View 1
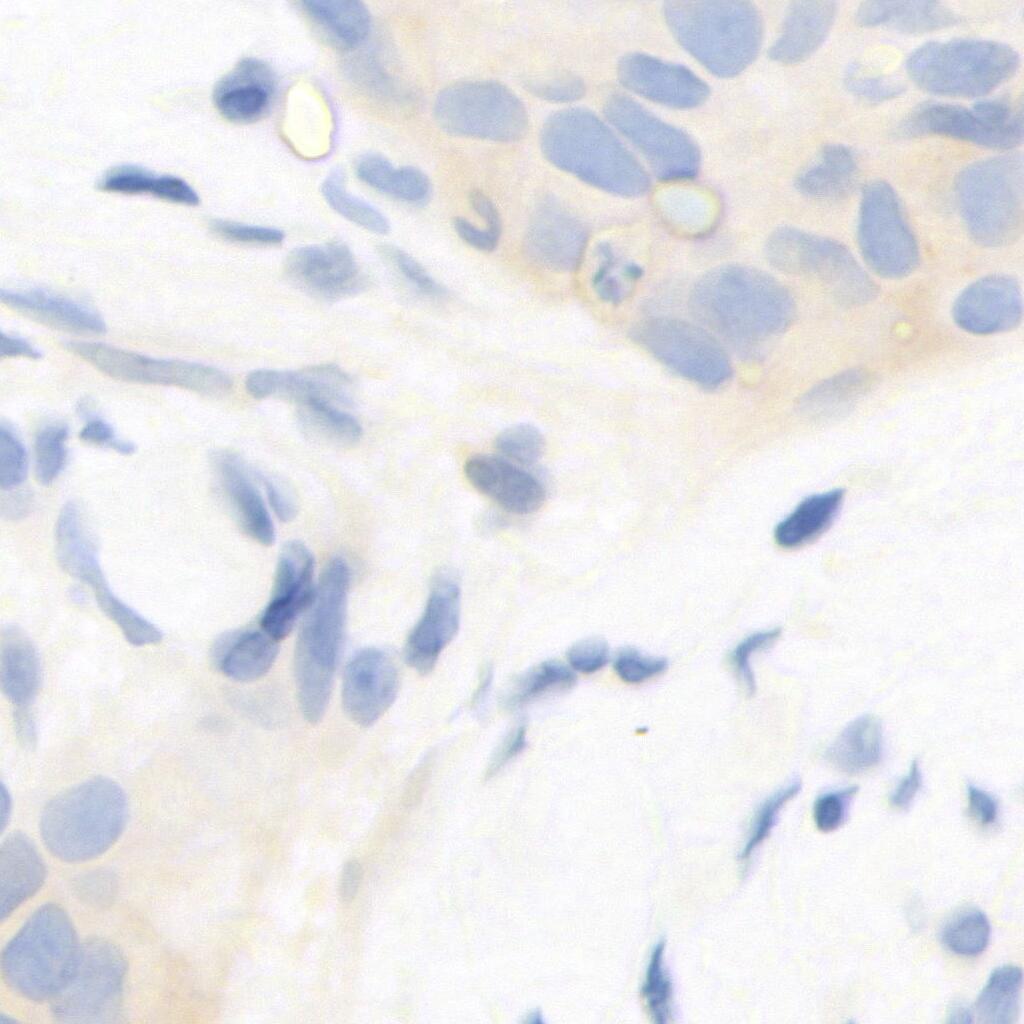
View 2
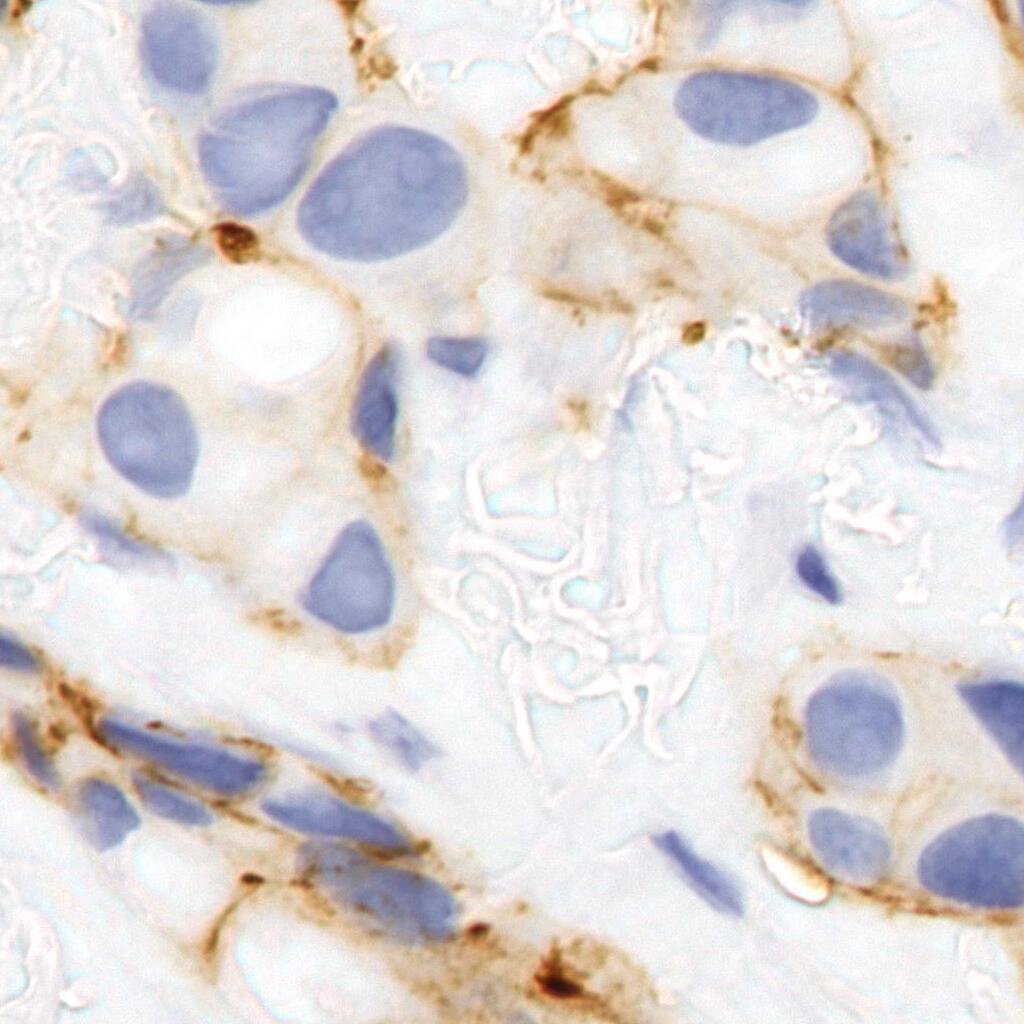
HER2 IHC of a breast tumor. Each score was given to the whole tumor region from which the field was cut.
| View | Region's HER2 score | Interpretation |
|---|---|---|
| 1 | 0 | negative |
| 2 | 1+ | negative |